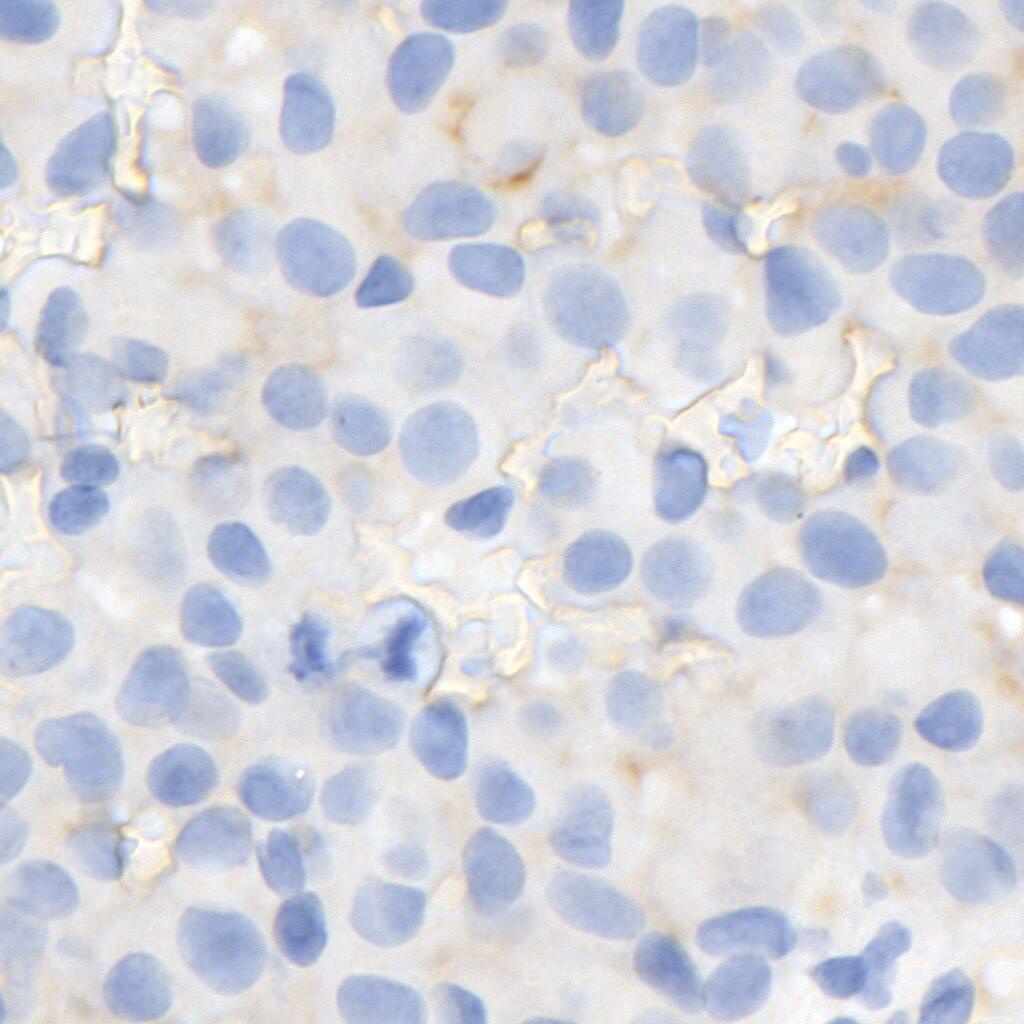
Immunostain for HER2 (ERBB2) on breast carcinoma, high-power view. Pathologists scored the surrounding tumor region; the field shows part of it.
Region's HER2 IHC score: 0
Interpretation: negative